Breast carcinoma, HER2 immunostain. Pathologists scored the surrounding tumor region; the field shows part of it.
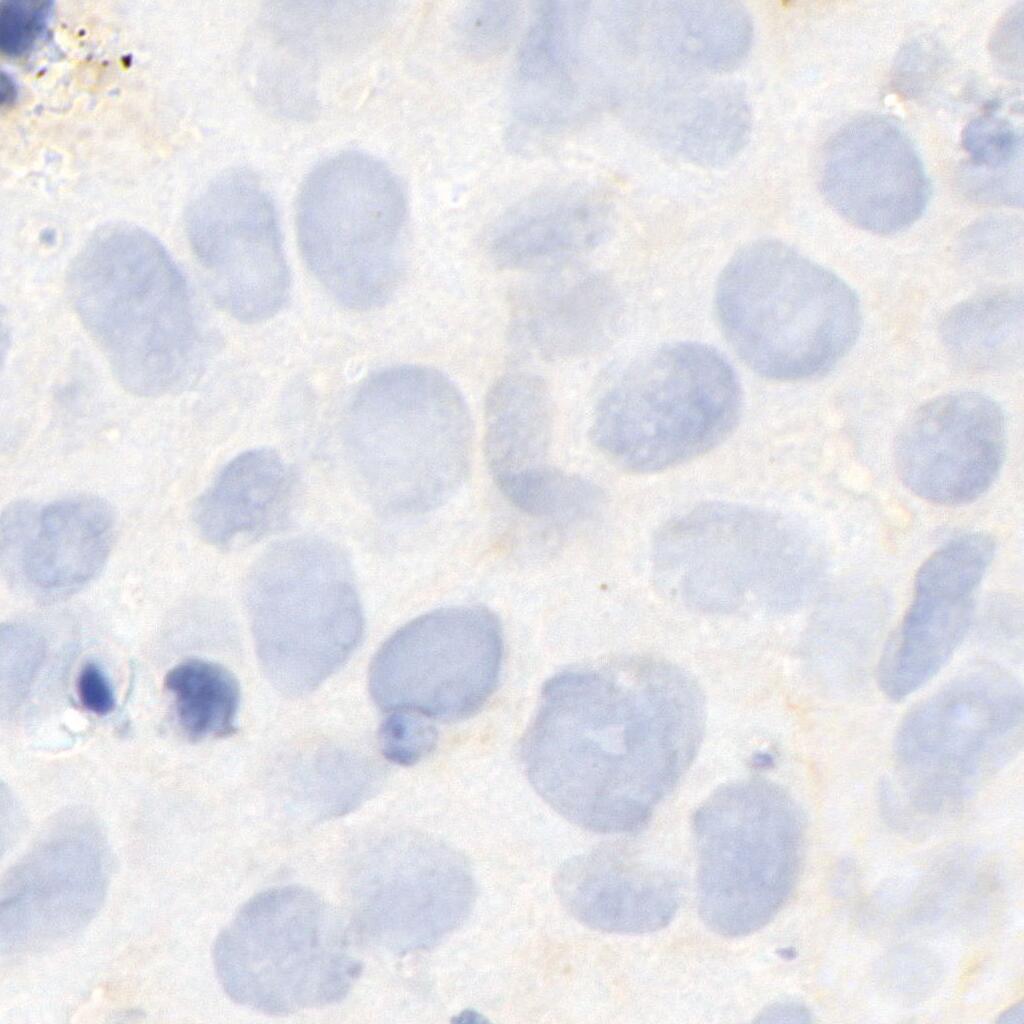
Region's HER2 IHC score: 0, negative. A patient's HER2 score is read over the whole tumor, not one field.